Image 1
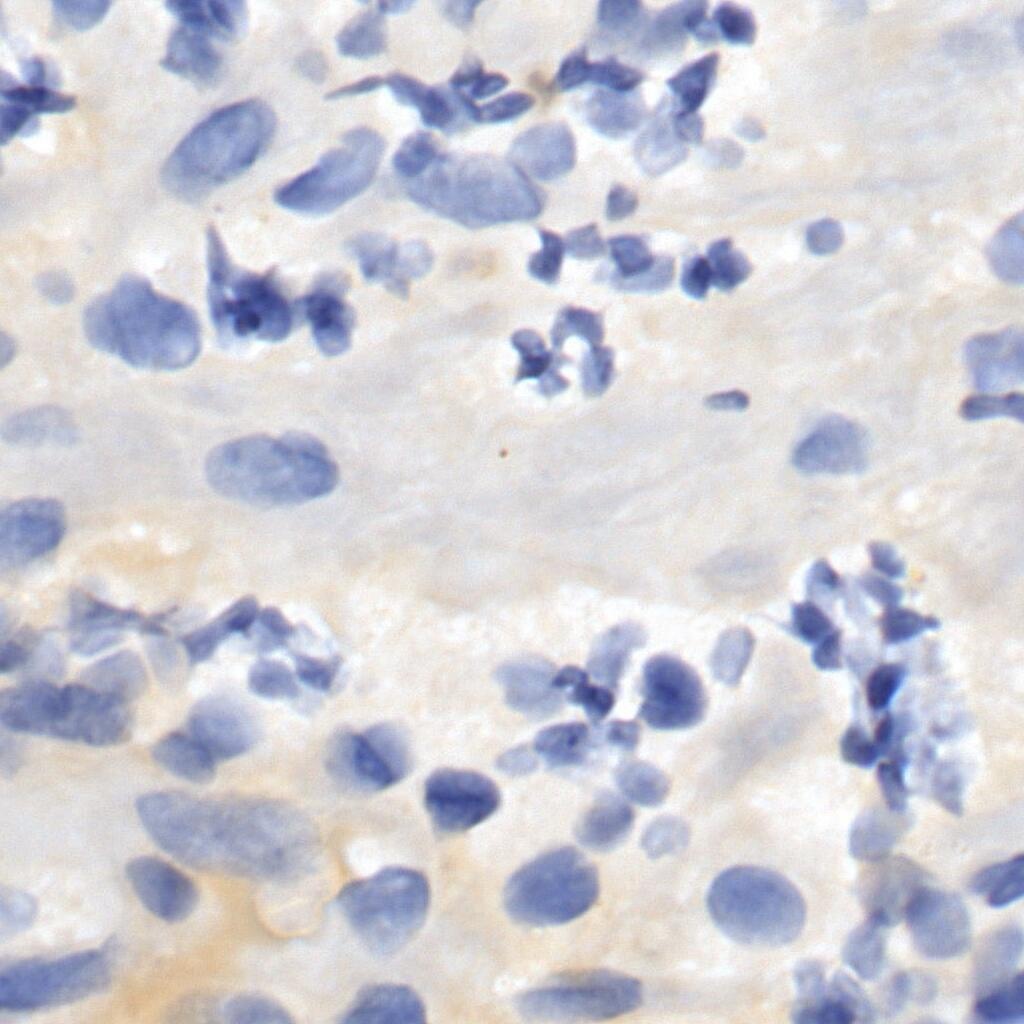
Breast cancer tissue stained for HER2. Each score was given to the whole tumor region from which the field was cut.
{"region_her2_score": "0", "interpretation": "negative"}
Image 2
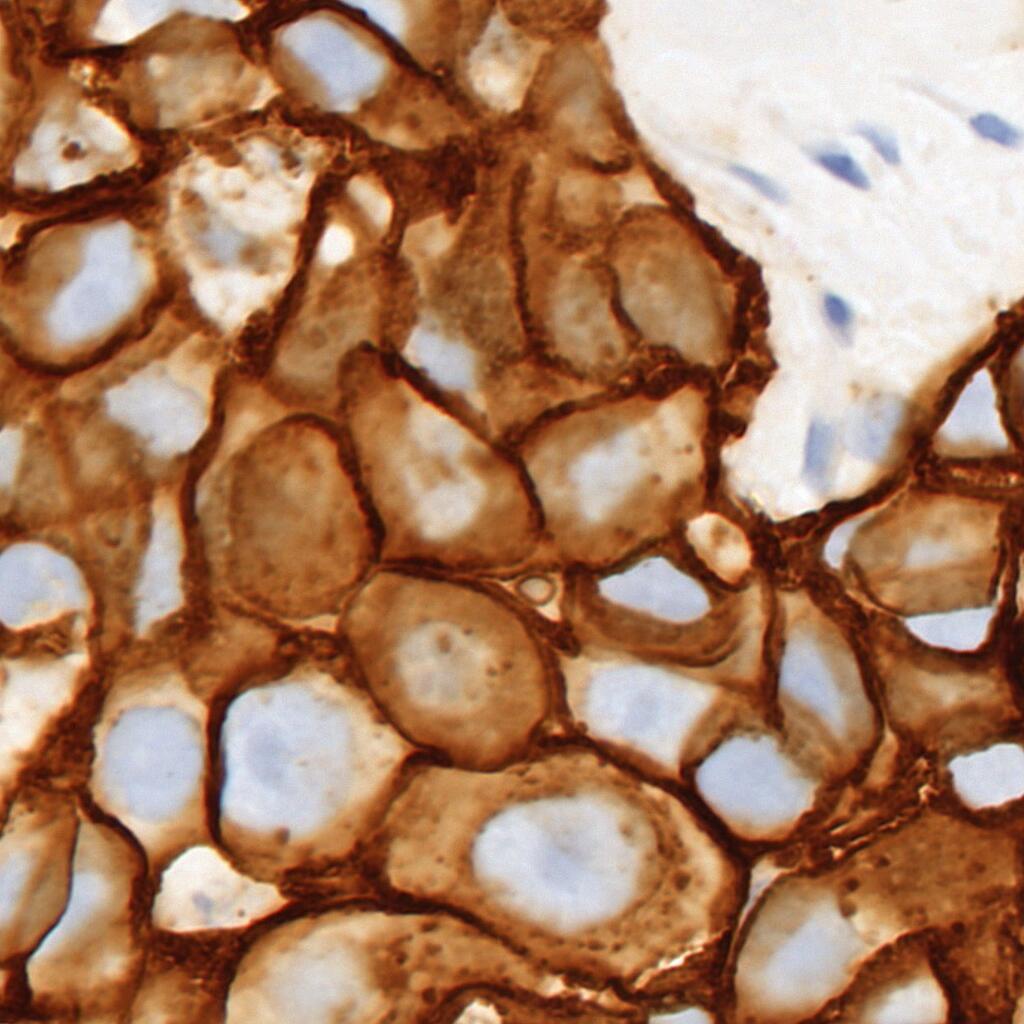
{"region_her2_score": "3+", "interpretation": "positive"}
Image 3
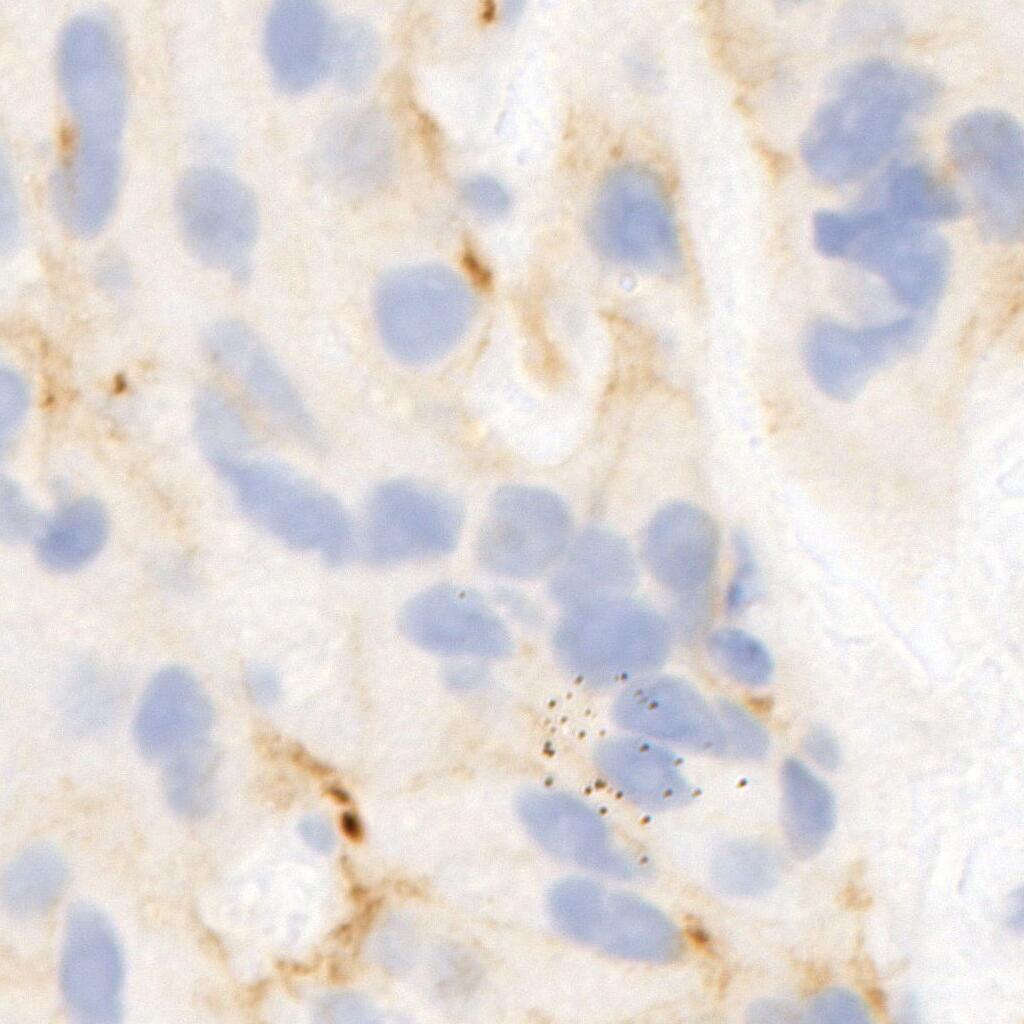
{"region_her2_score": "1+", "interpretation": "negative"}
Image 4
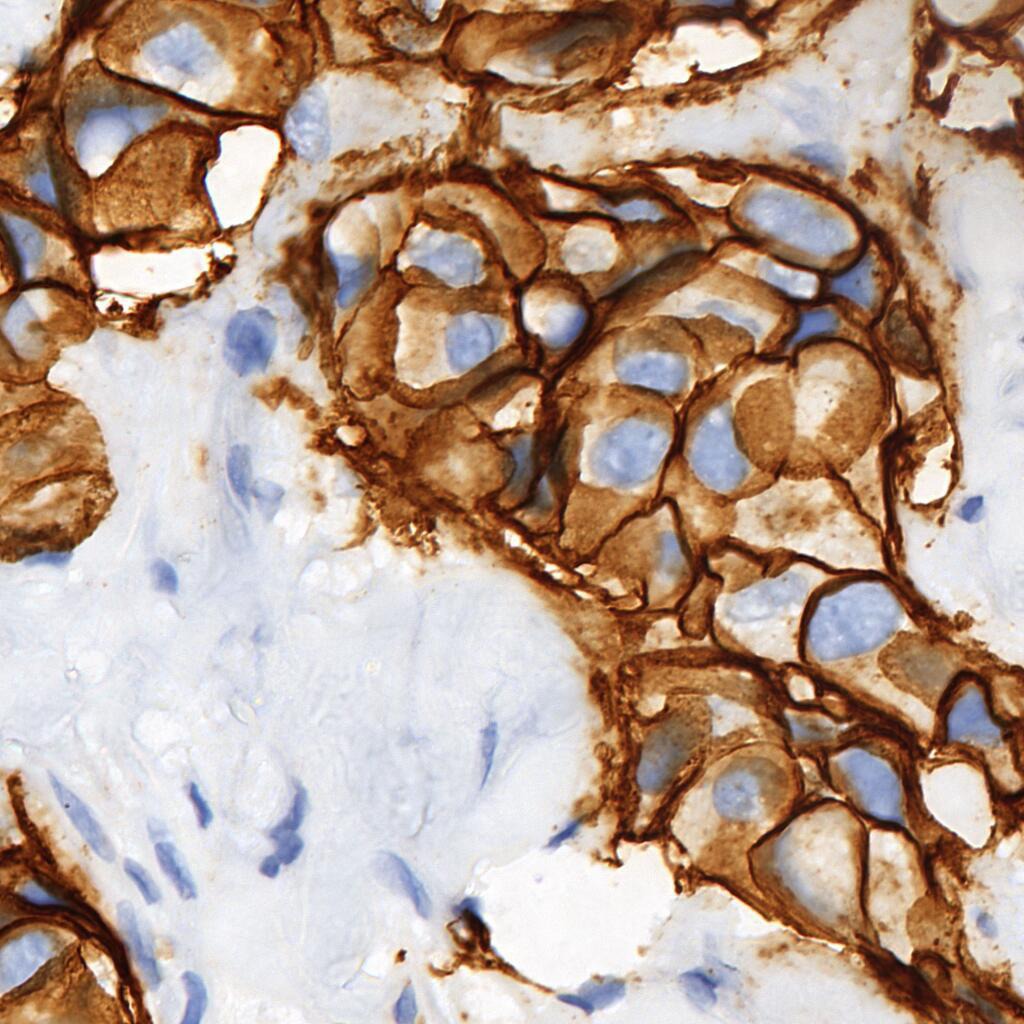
{"region_her2_ihc_score": "3+", "interpretation": "positive"}